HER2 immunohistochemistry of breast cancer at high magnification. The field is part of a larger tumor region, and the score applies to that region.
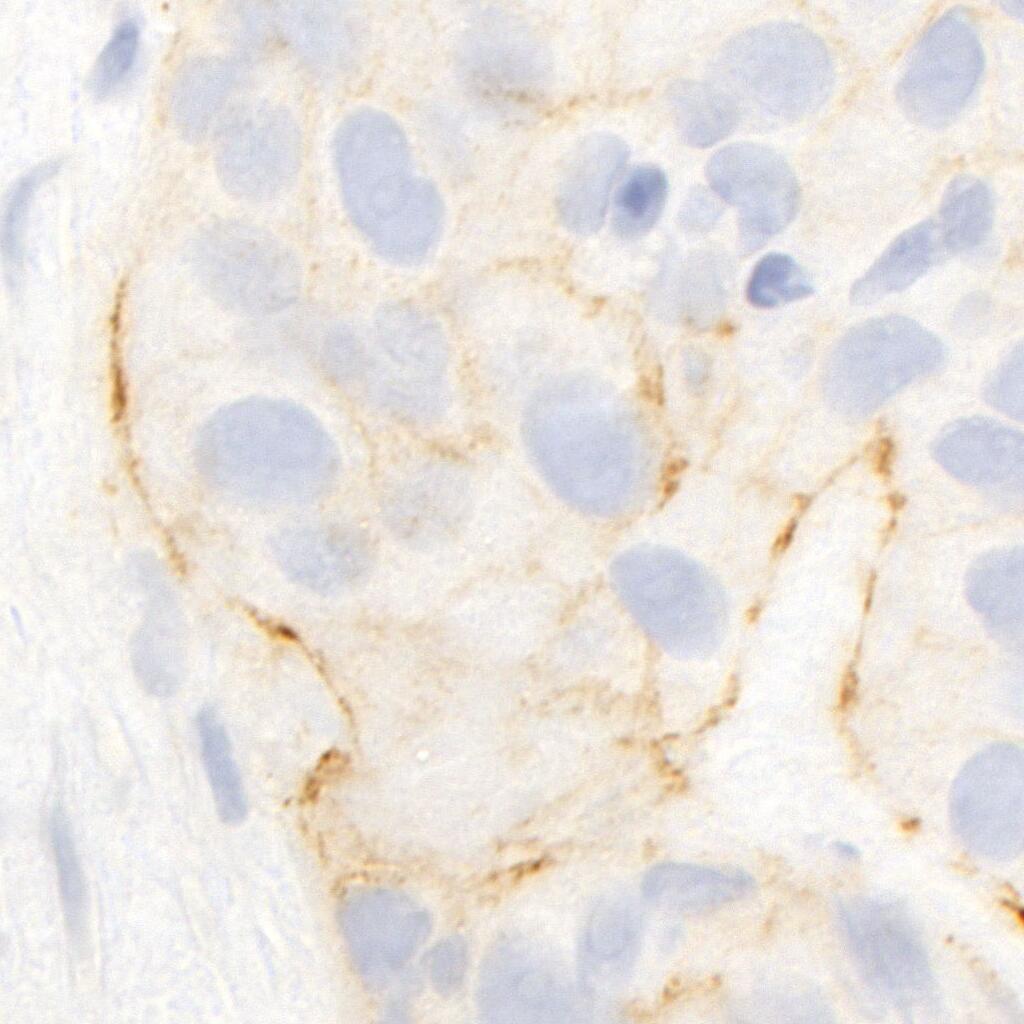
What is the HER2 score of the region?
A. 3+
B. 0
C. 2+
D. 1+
D. 1+